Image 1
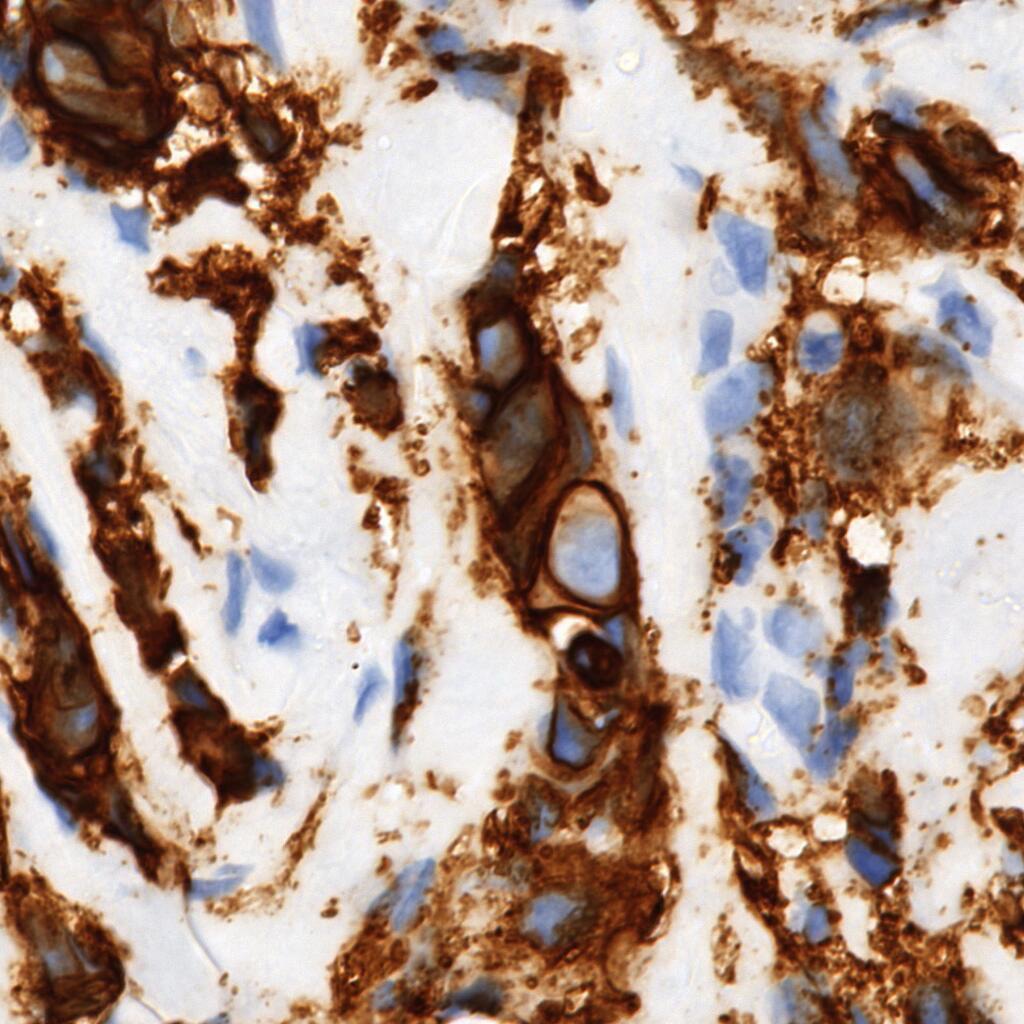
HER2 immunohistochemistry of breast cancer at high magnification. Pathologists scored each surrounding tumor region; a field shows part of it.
IHC score of the tumor region: 3+
Interpretation: positive
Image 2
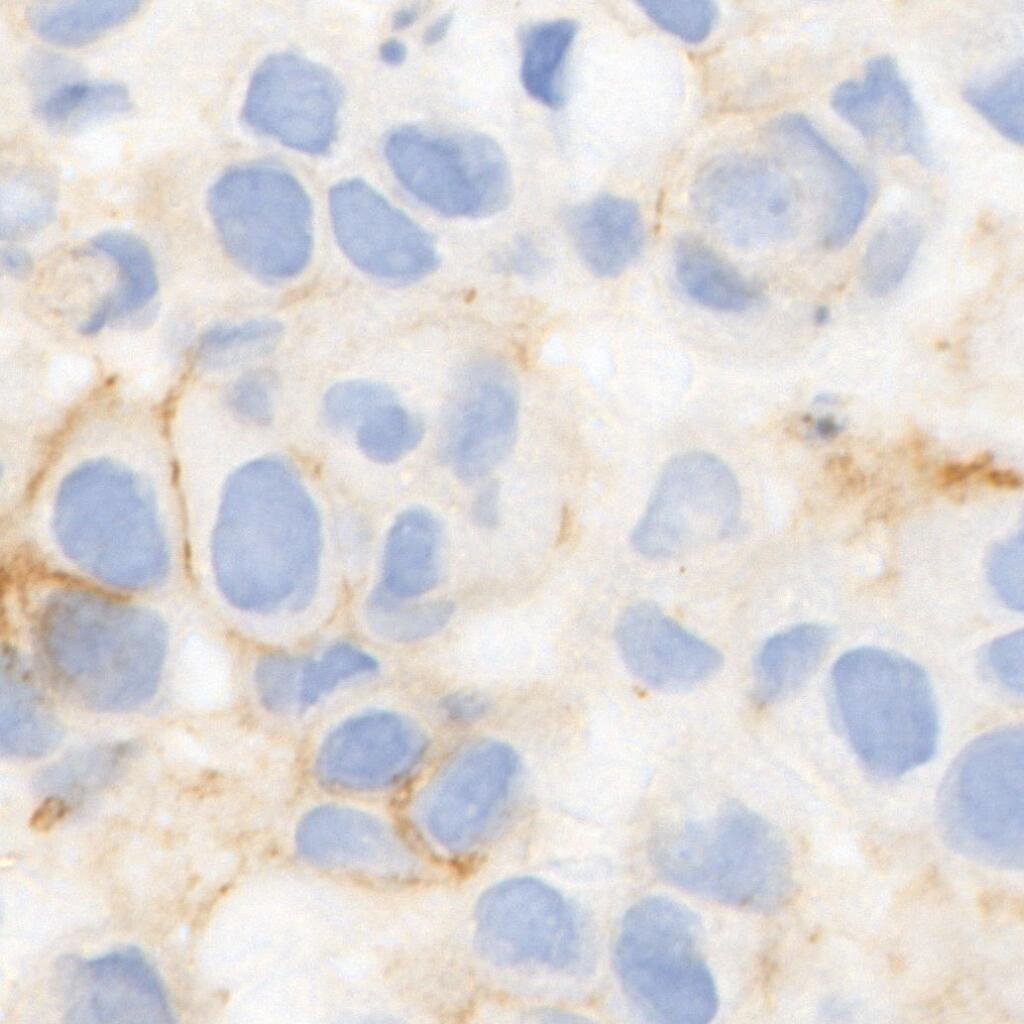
IHC score of the tumor region: 1+
Interpretation: negative
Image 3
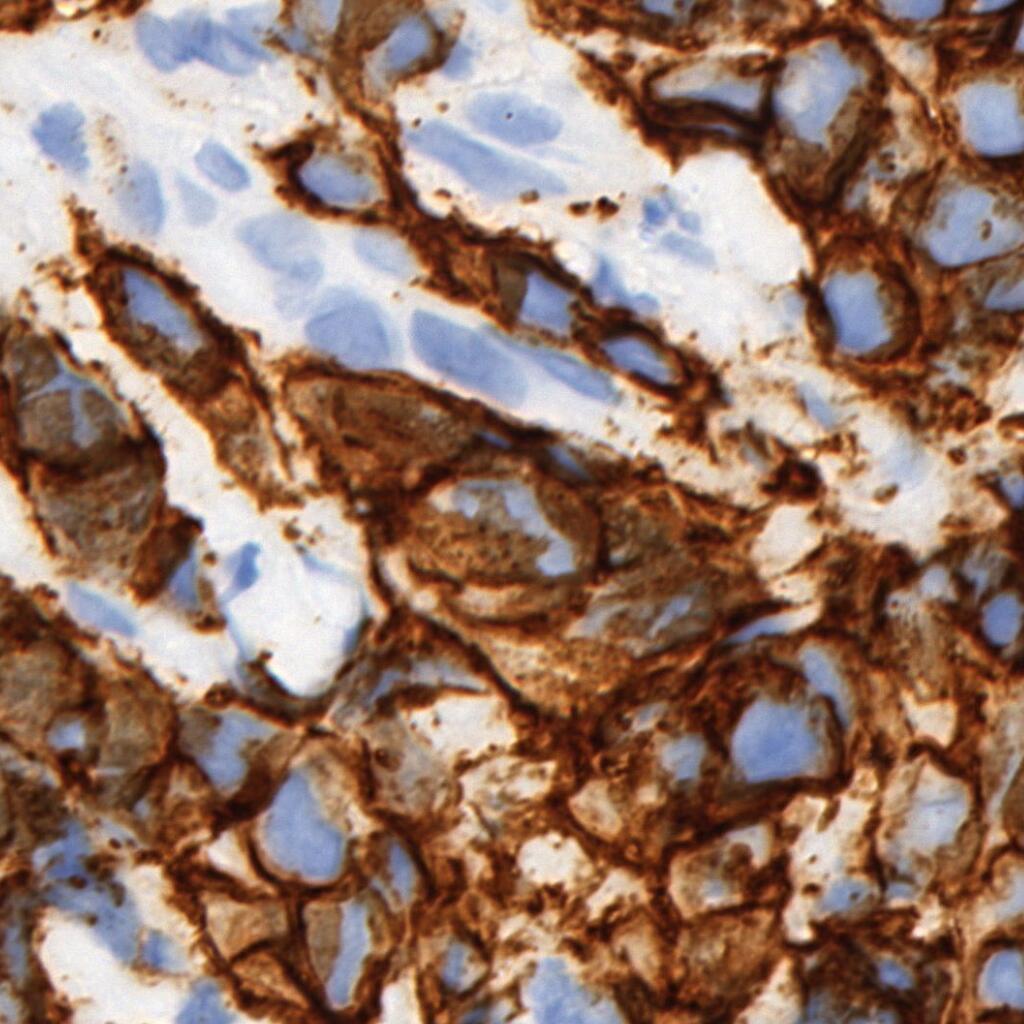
Region's HER2 IHC score: 3+
Interpretation: positive